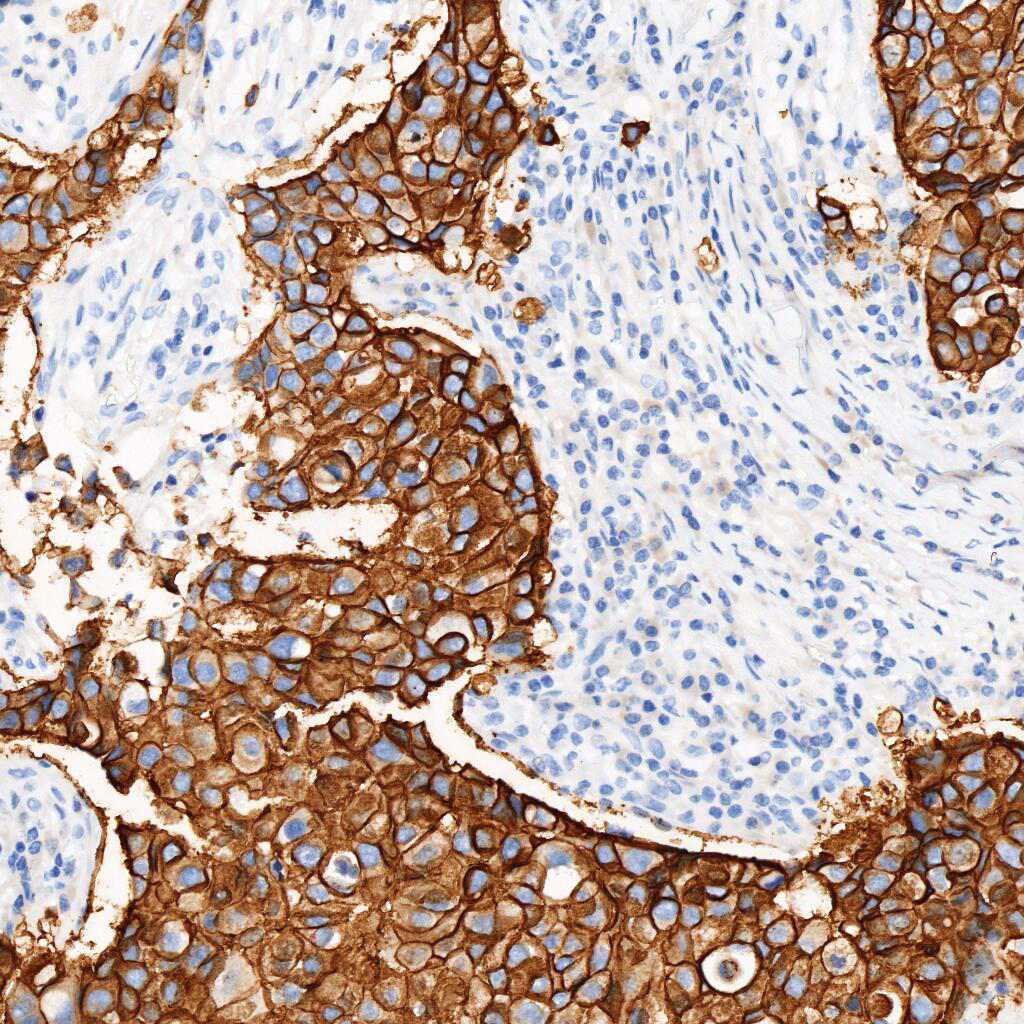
Immunostain for HER2 (ERBB2) on breast carcinoma, high-power view.
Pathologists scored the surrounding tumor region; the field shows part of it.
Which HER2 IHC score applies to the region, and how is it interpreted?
IHC score of the tumor region: 3+ (positive).